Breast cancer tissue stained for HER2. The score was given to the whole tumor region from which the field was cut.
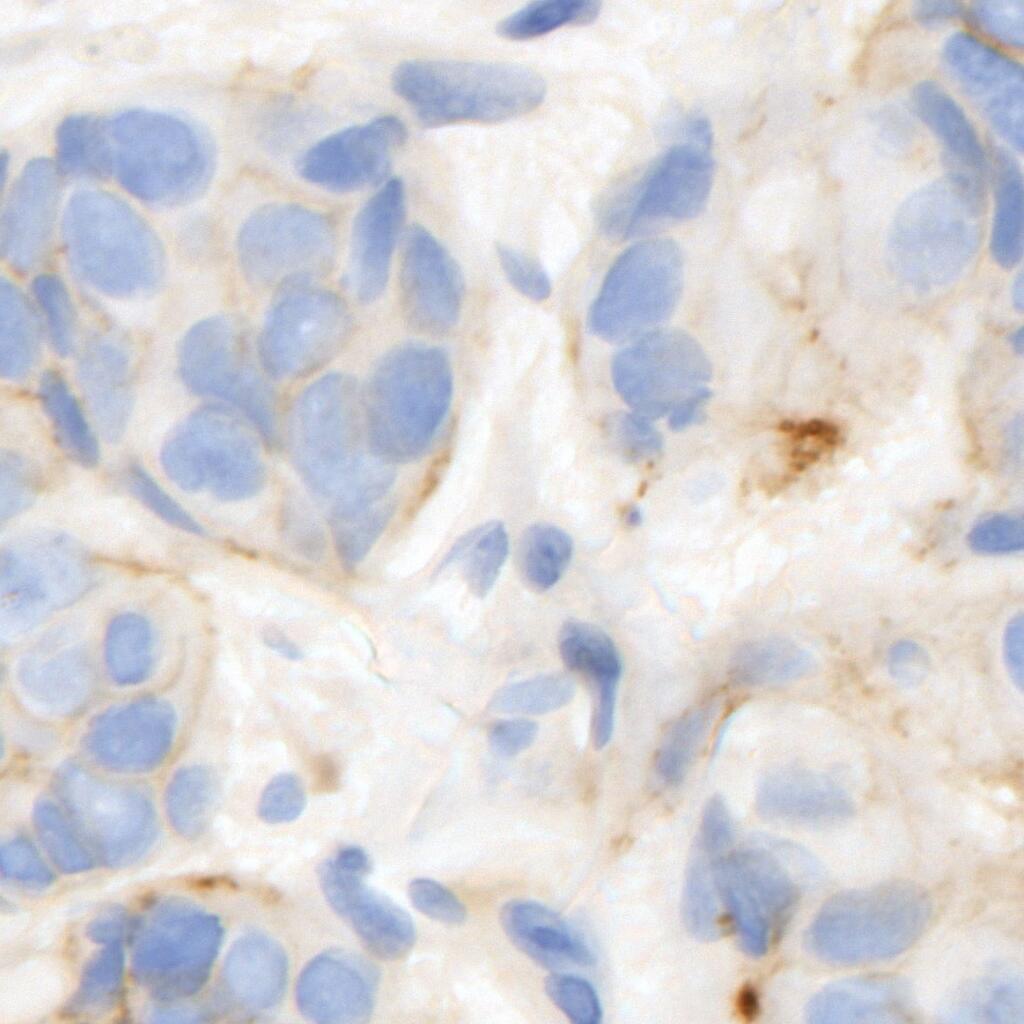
The region scores 1+, which is negative.